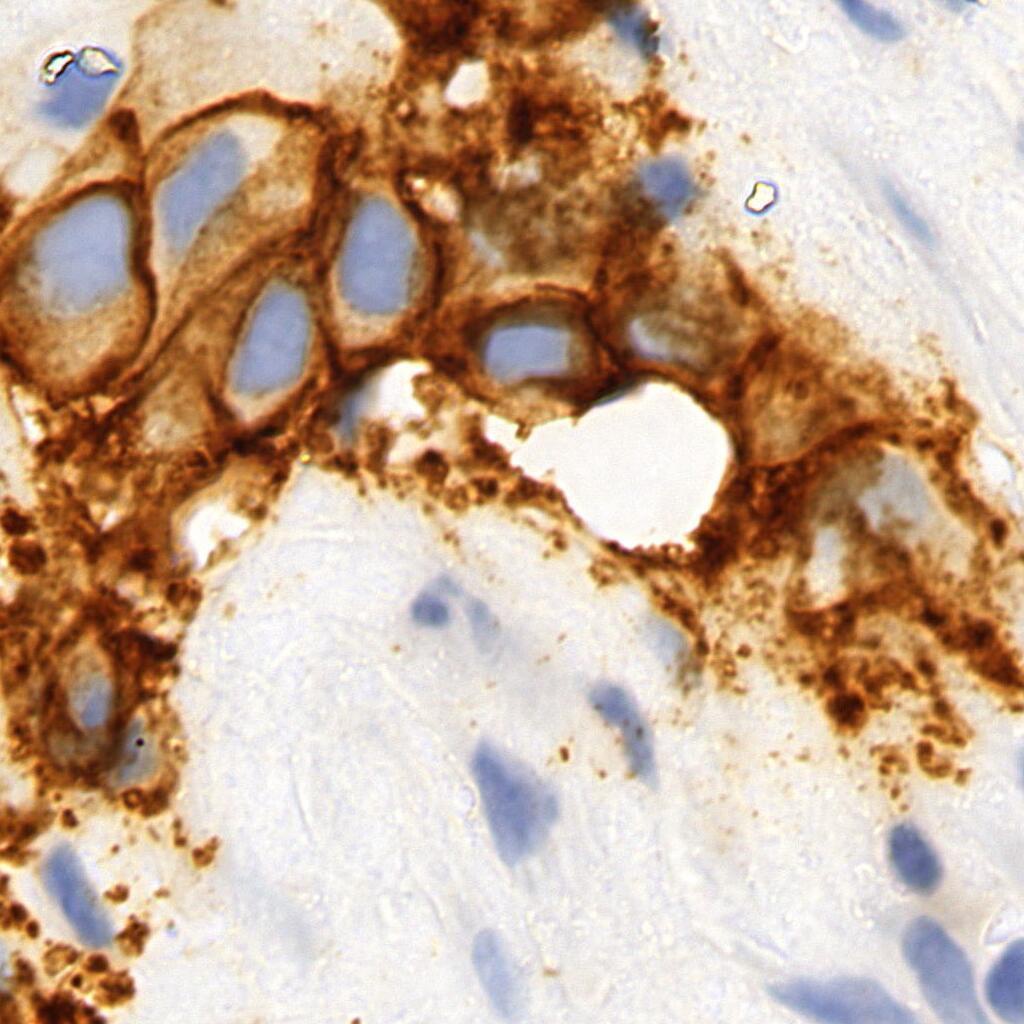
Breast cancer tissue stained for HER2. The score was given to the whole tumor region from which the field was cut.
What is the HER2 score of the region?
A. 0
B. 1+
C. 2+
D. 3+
D. 3+